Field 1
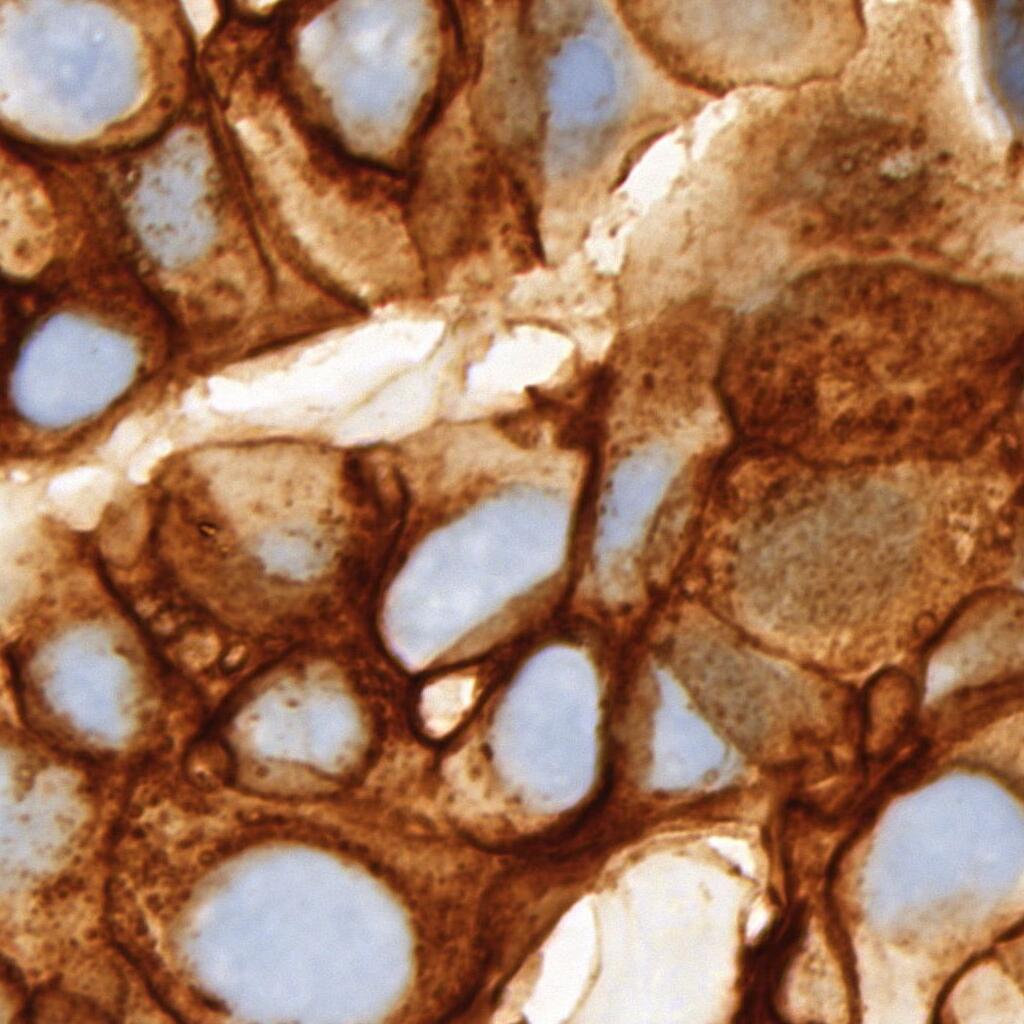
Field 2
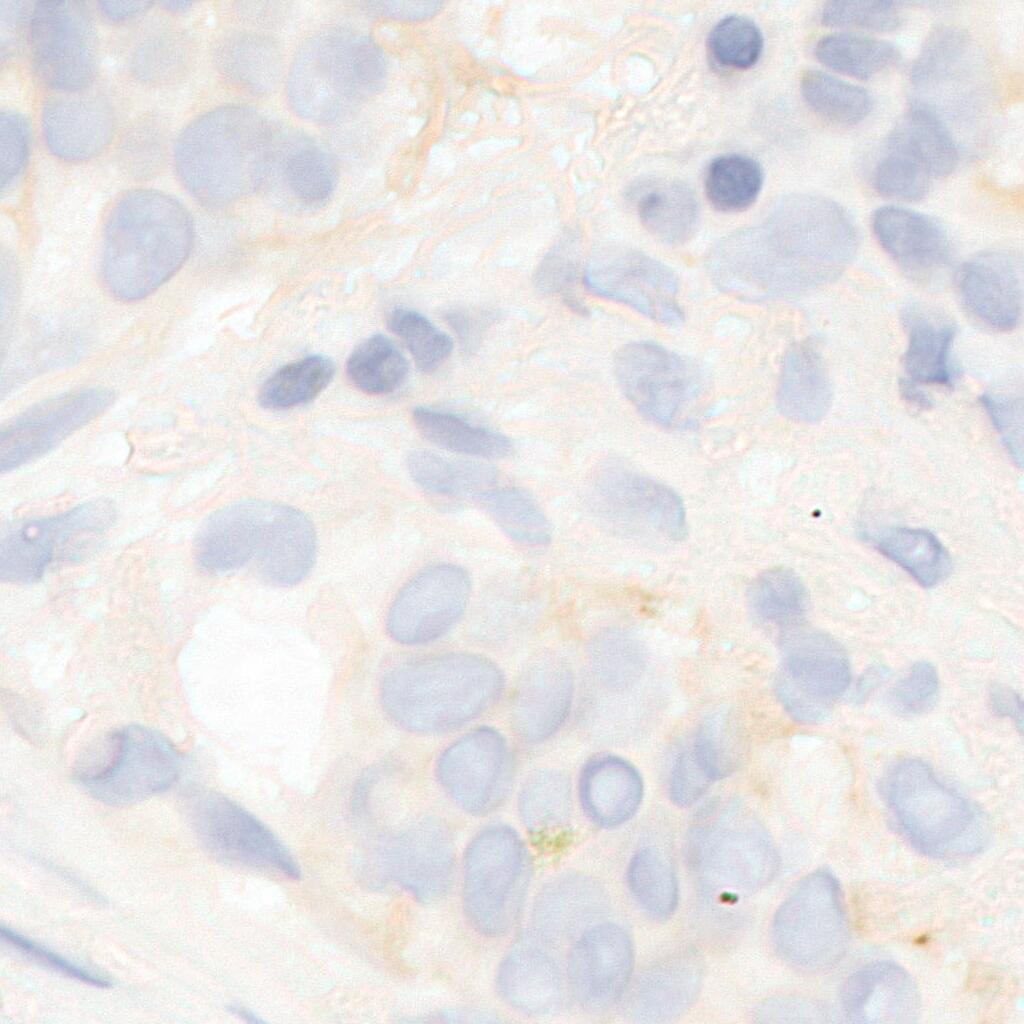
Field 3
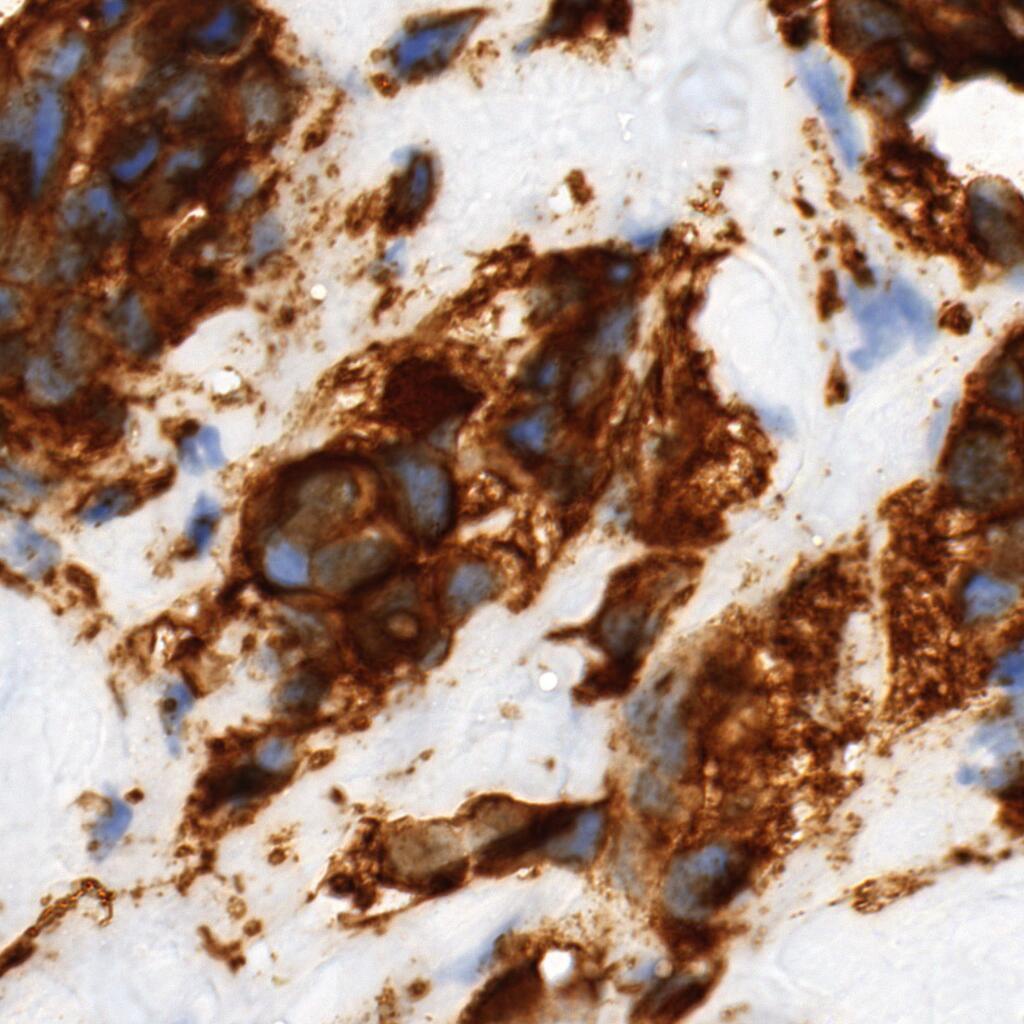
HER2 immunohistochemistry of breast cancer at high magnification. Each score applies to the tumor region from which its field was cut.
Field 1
{"region_her2_score": "3+", "interpretation": "positive"}
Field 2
{"region_her2_score": "0", "interpretation": "negative"}
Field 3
{"region_her2_ihc_score": "3+", "interpretation": "positive"}